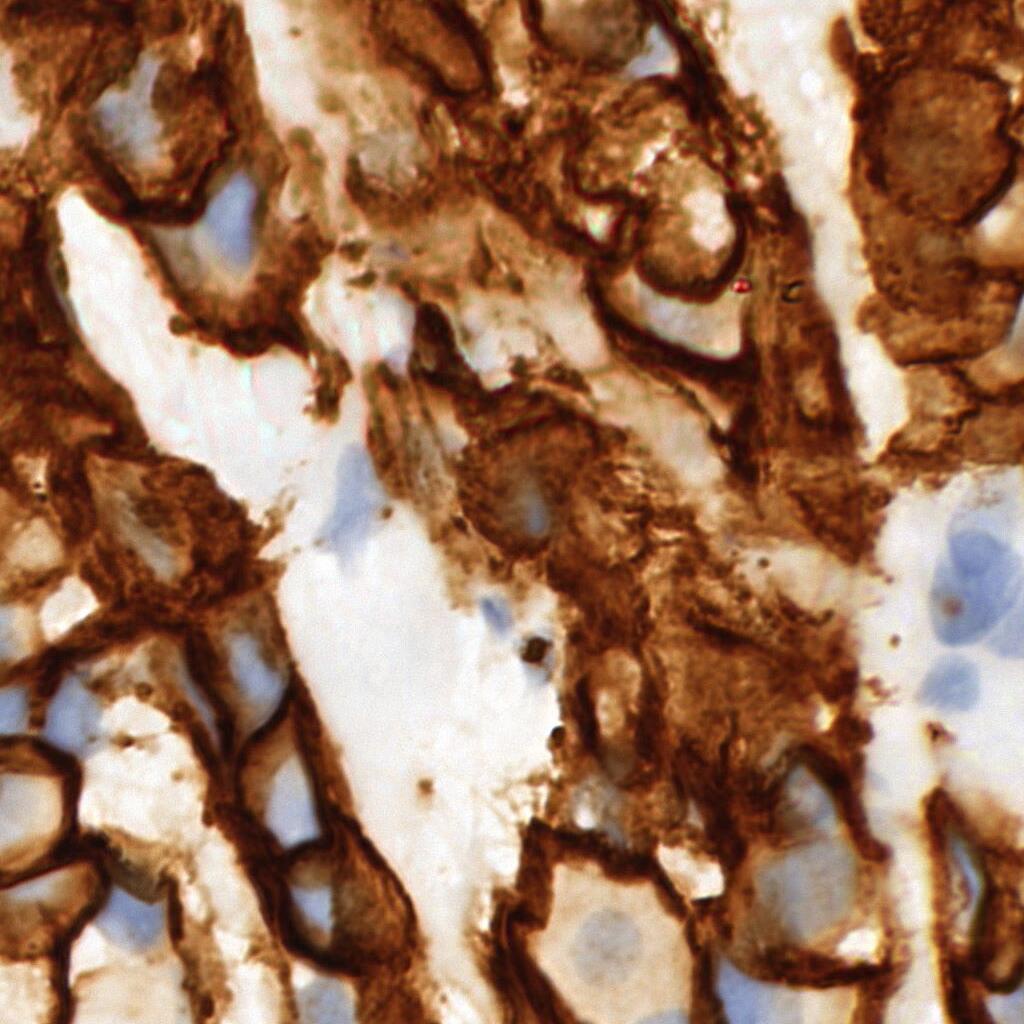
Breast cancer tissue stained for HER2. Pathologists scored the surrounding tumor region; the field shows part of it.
HER2 score of the region: 3+
Interpretation: positive